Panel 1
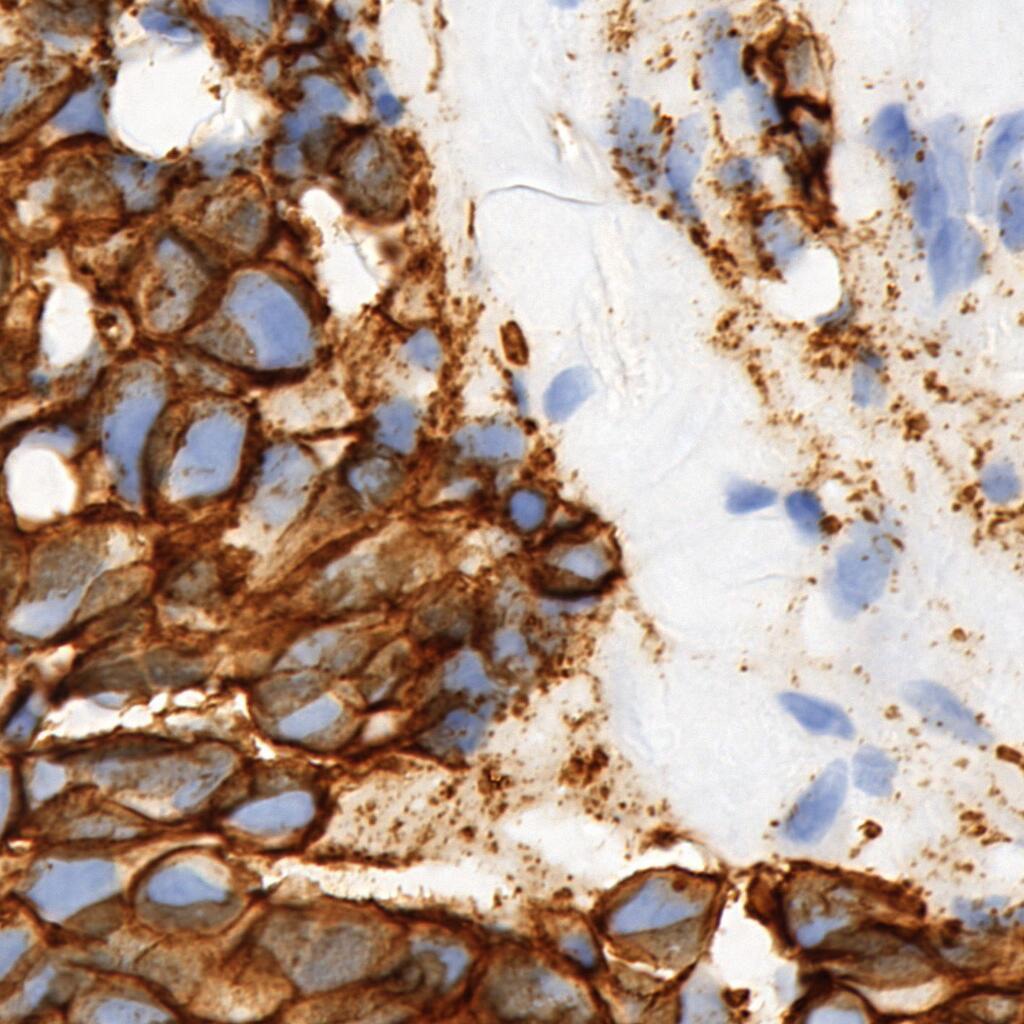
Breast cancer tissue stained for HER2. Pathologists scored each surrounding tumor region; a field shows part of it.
{"region_her2_ihc_score": "3+", "interpretation": "positive"}
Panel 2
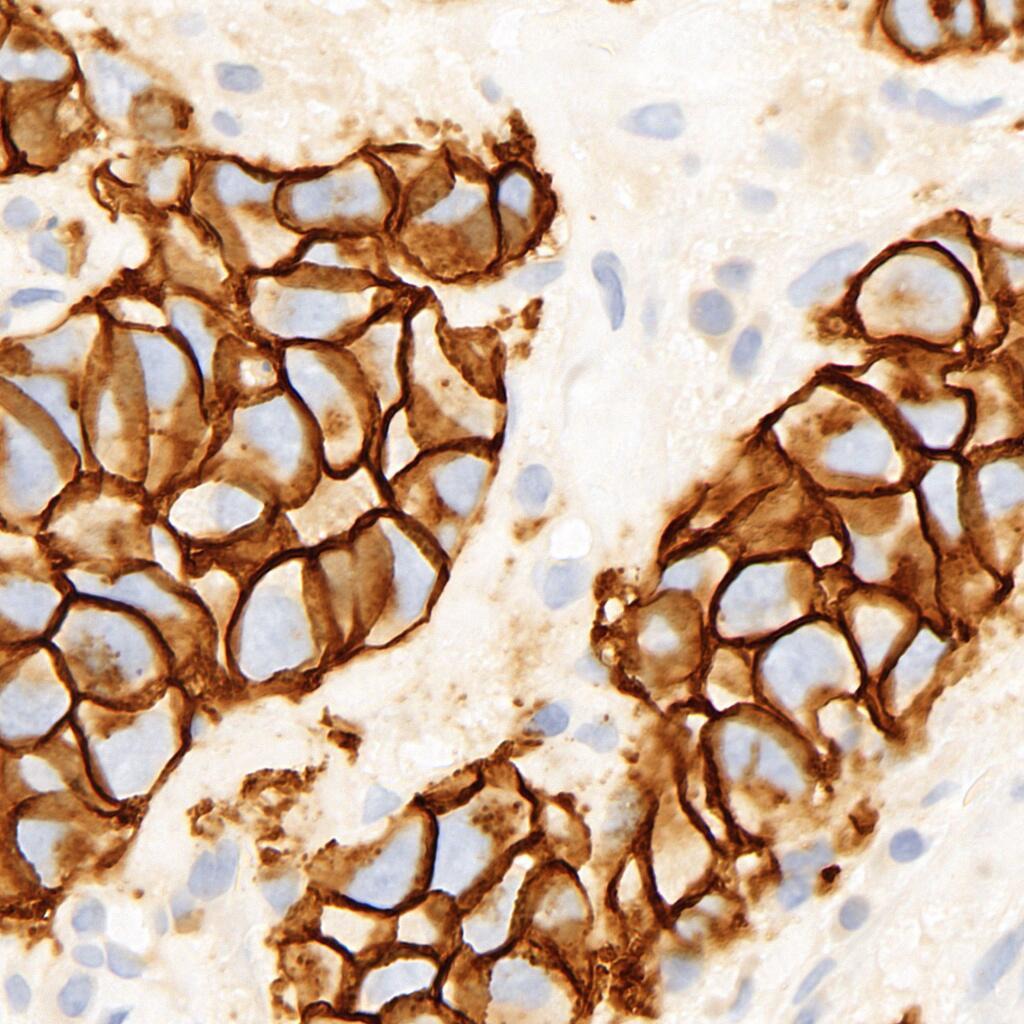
{"region_her2_ihc_score": "3+", "interpretation": "positive"}